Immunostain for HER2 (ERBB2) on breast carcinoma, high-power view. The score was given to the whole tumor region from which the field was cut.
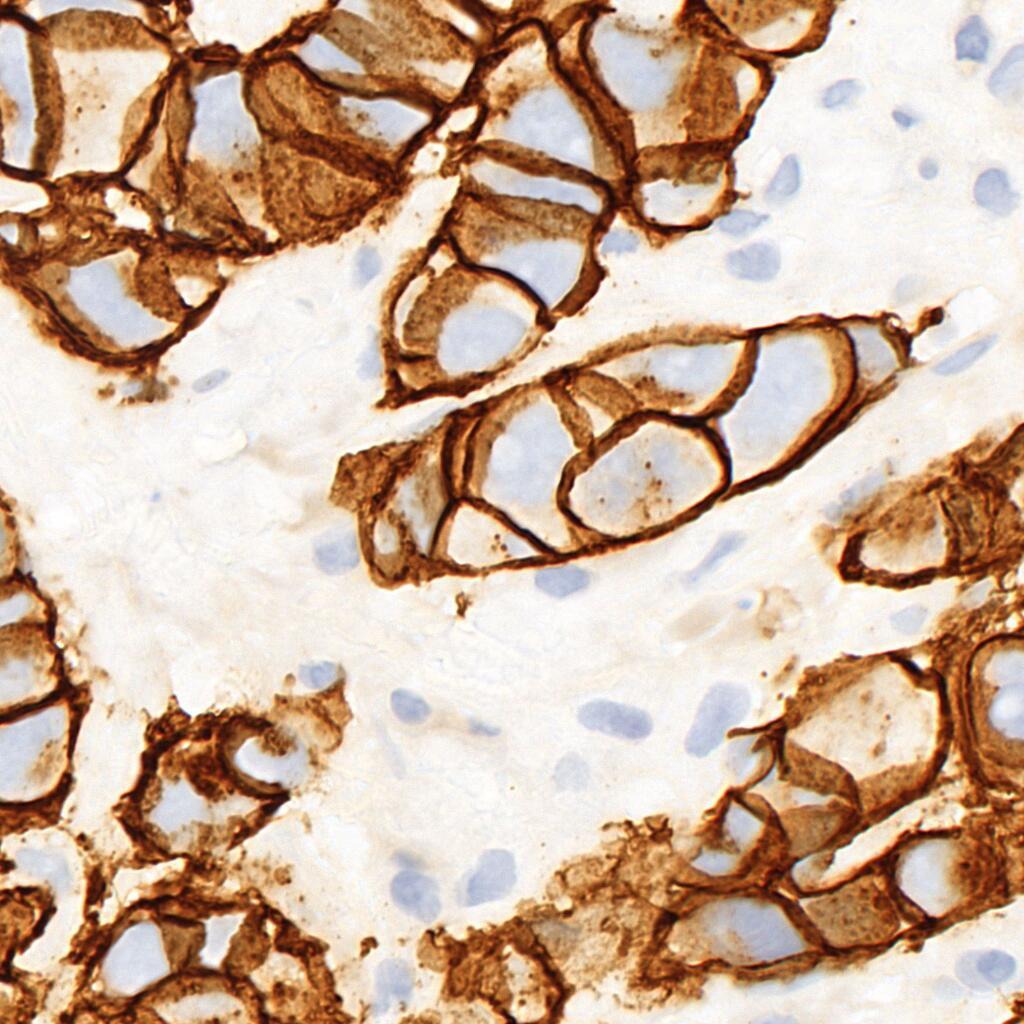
HER2 score of the region: 3+
Interpretation: positive